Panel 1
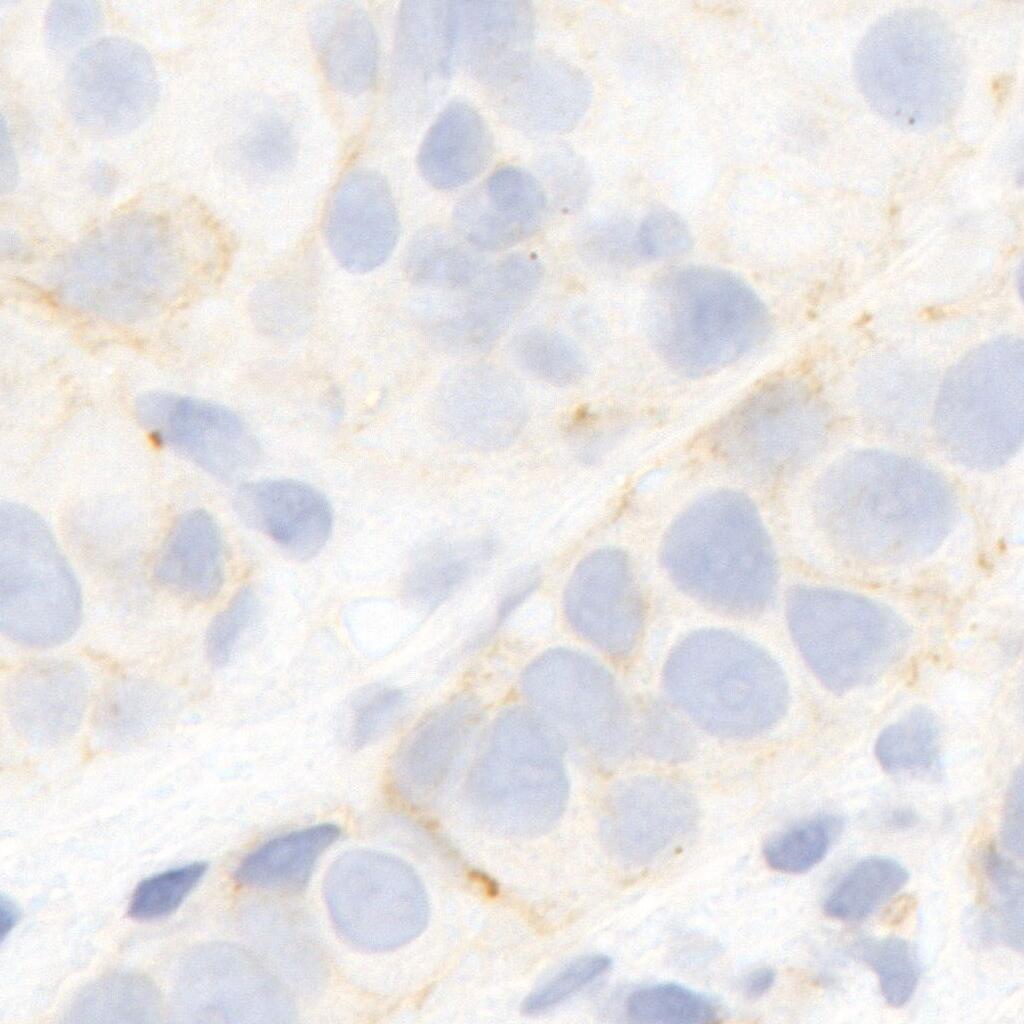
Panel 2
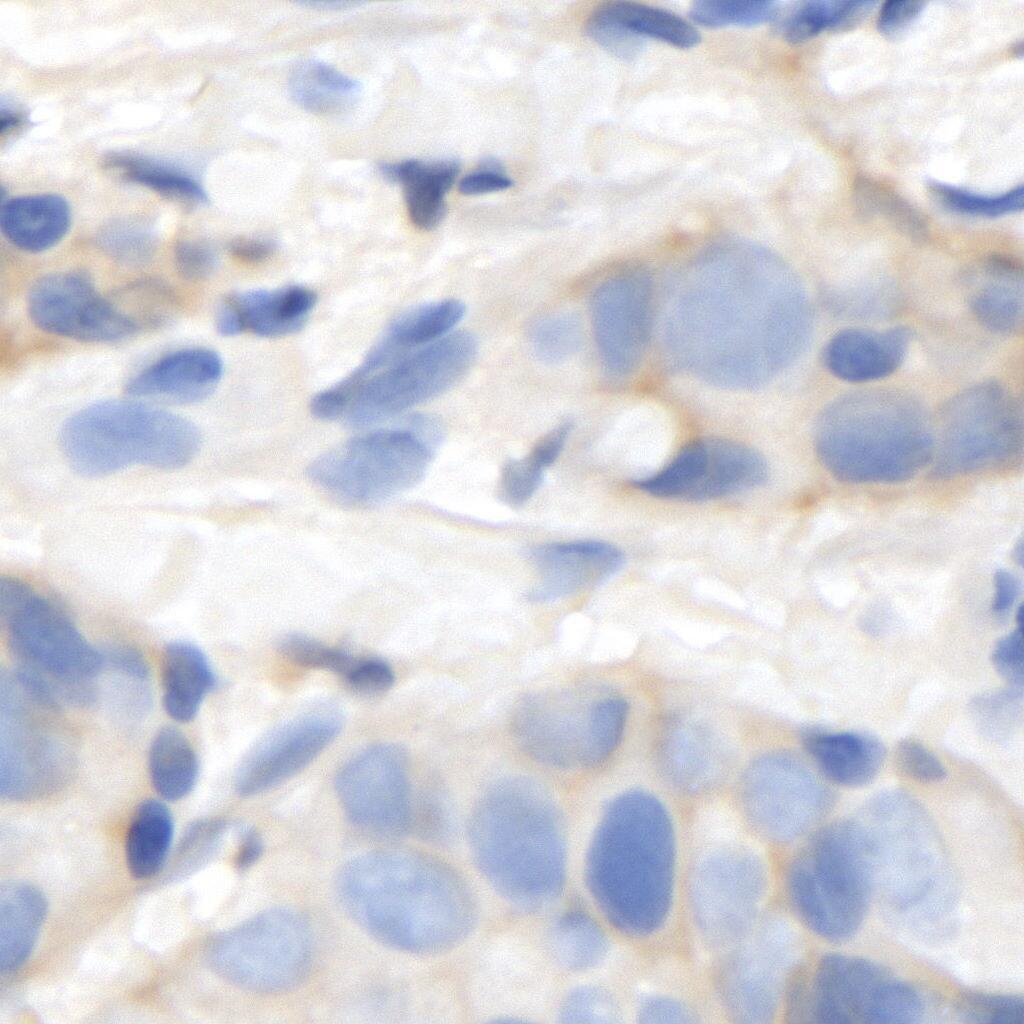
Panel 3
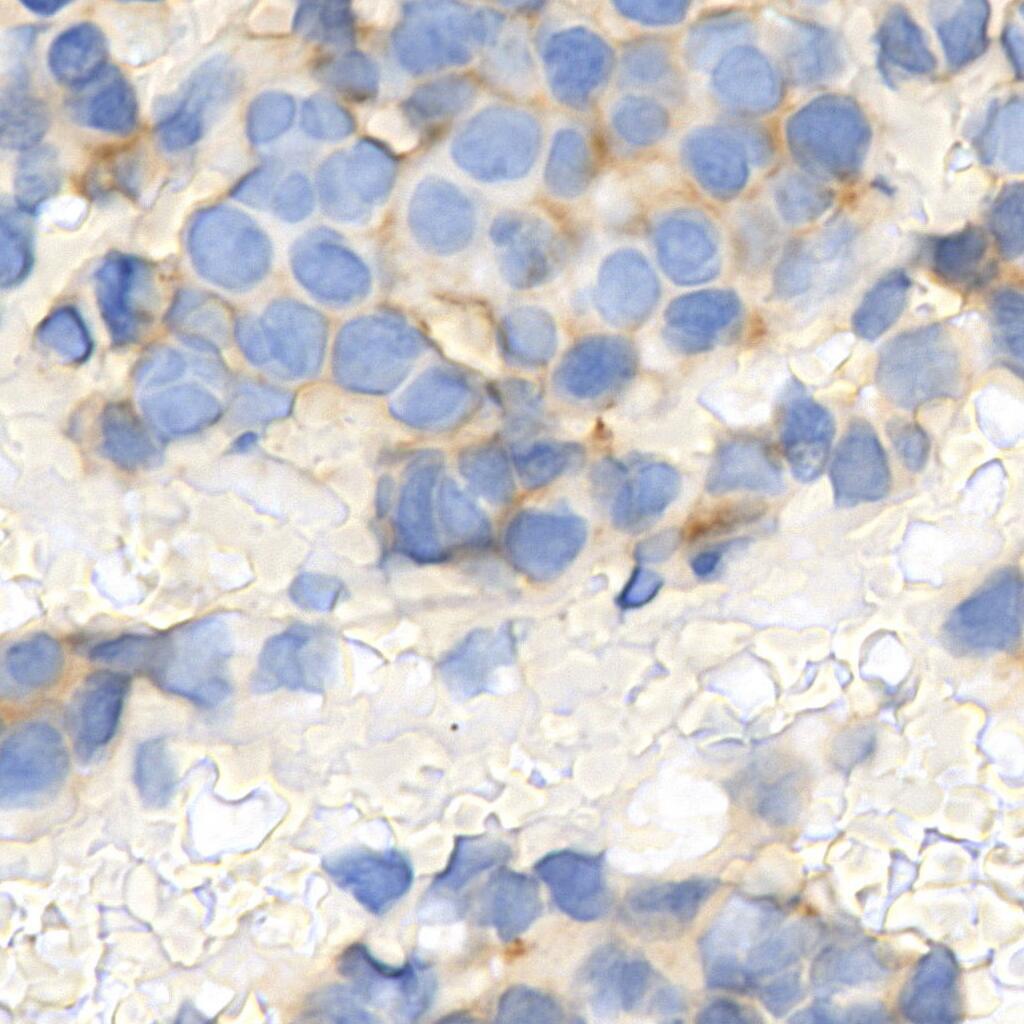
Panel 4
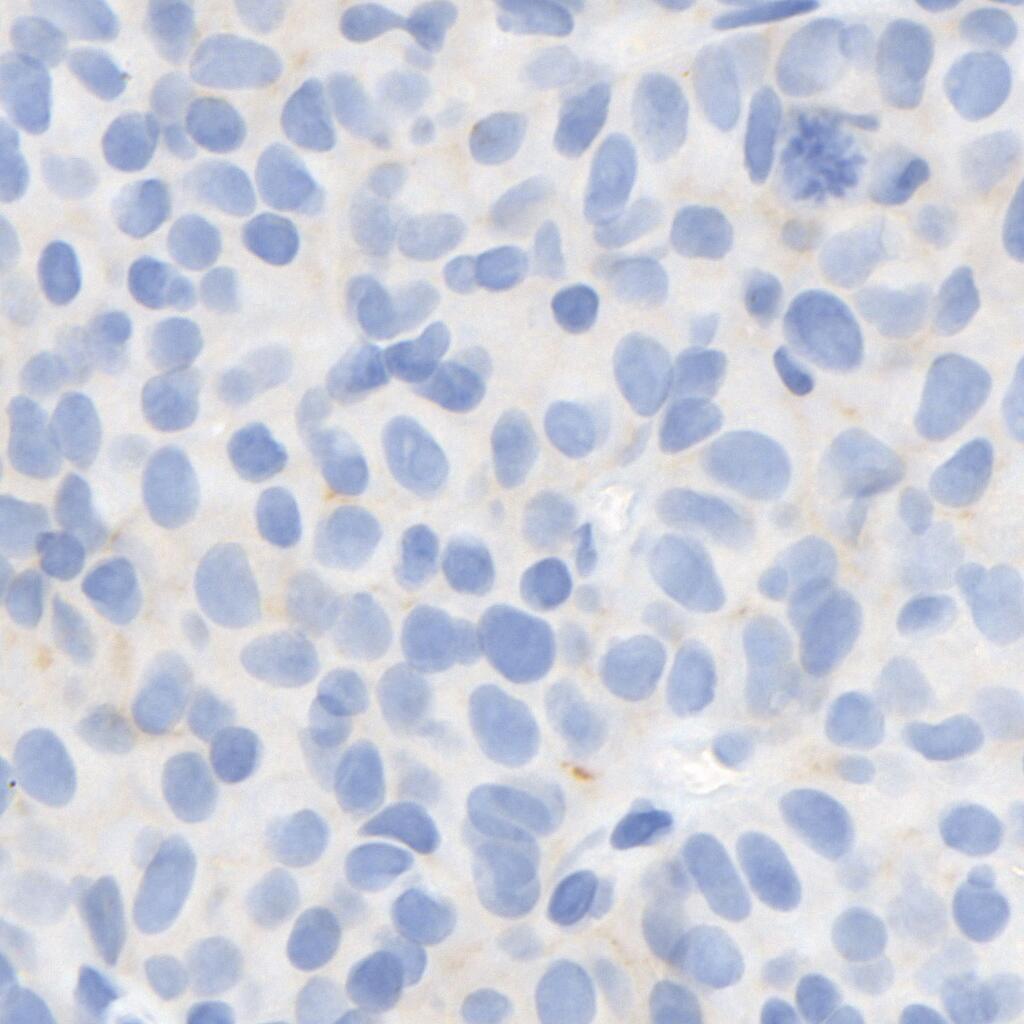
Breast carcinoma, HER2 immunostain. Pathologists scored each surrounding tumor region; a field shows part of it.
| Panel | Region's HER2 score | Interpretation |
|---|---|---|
| 1 | 1+ | negative |
| 2 | 1+ | negative |
| 3 | 1+ | negative |
| 4 | 0 | negative |